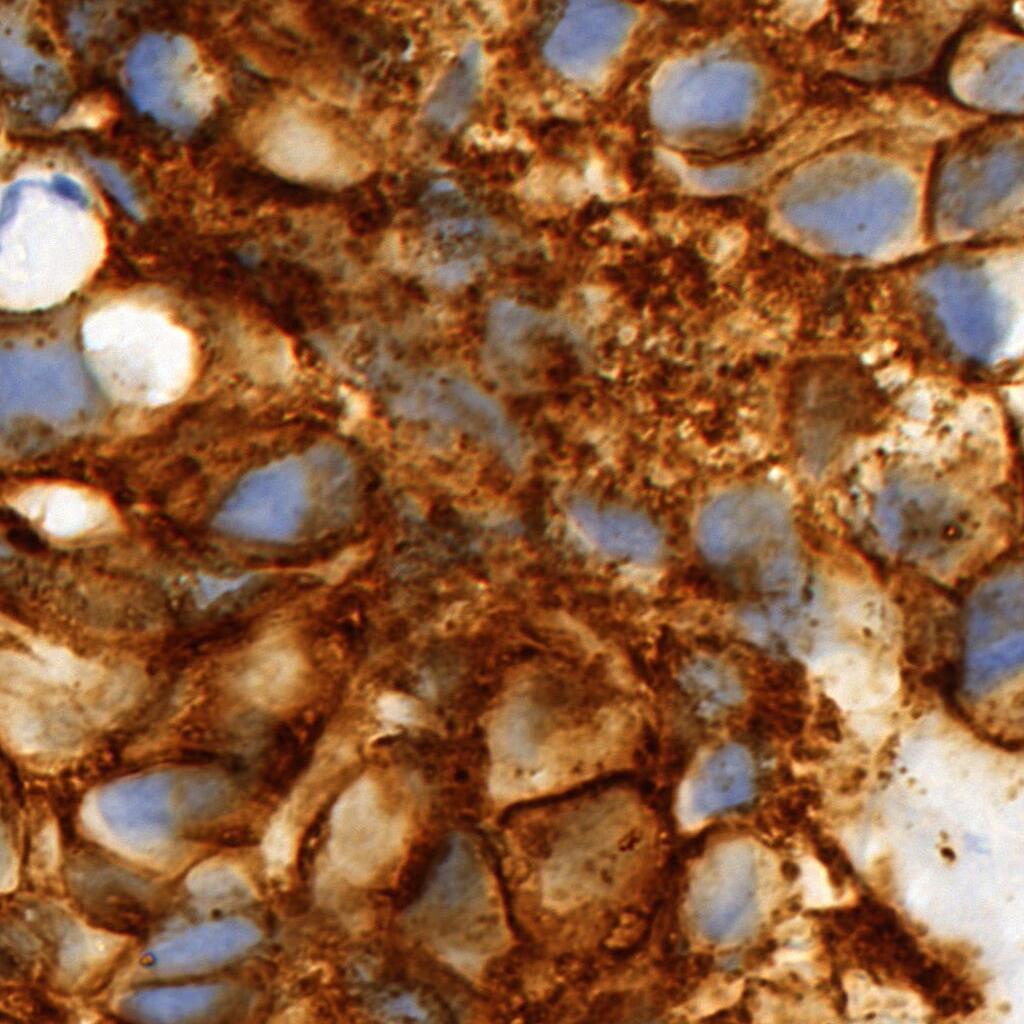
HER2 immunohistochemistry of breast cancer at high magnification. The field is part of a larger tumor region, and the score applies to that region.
The region is positive for HER2 by immunohistochemistry (score 3+).